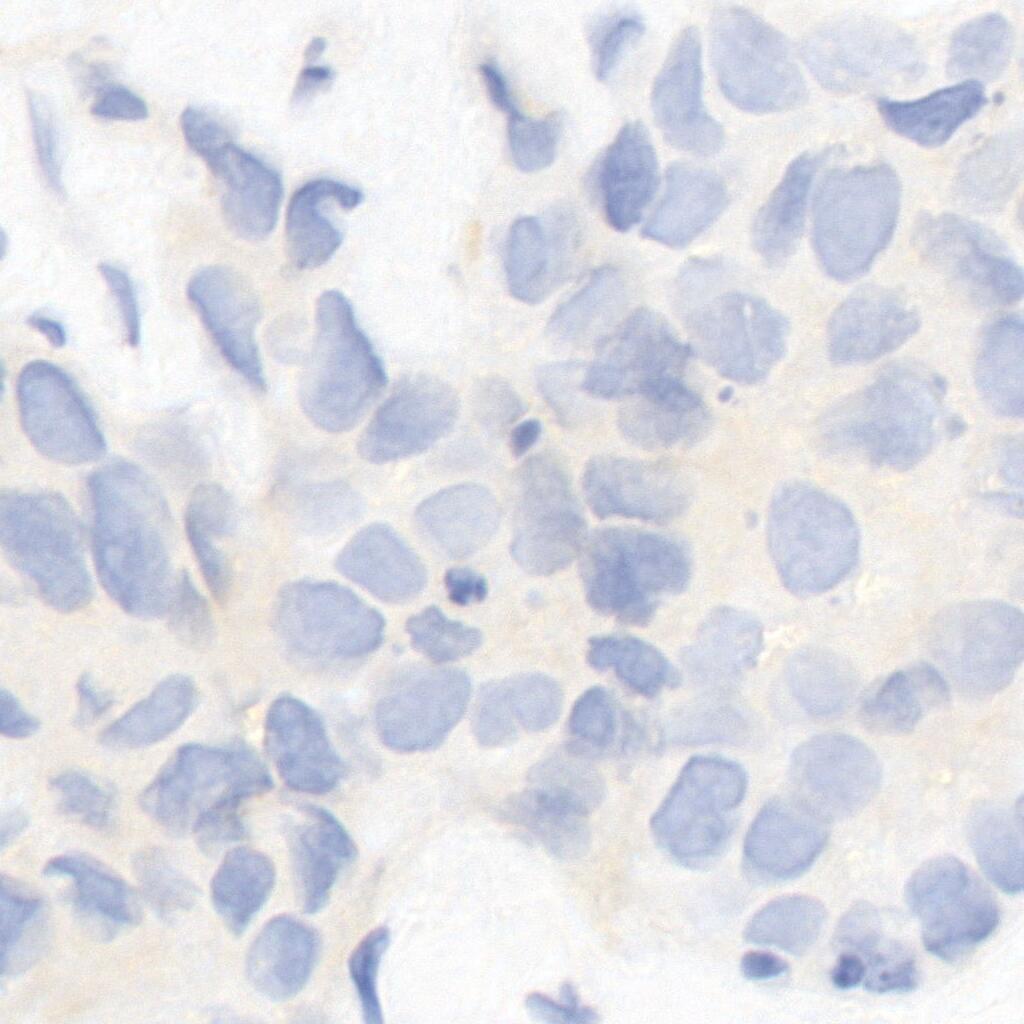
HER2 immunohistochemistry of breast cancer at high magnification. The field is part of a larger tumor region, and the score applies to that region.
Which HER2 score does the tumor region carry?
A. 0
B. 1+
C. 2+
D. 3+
A. 0